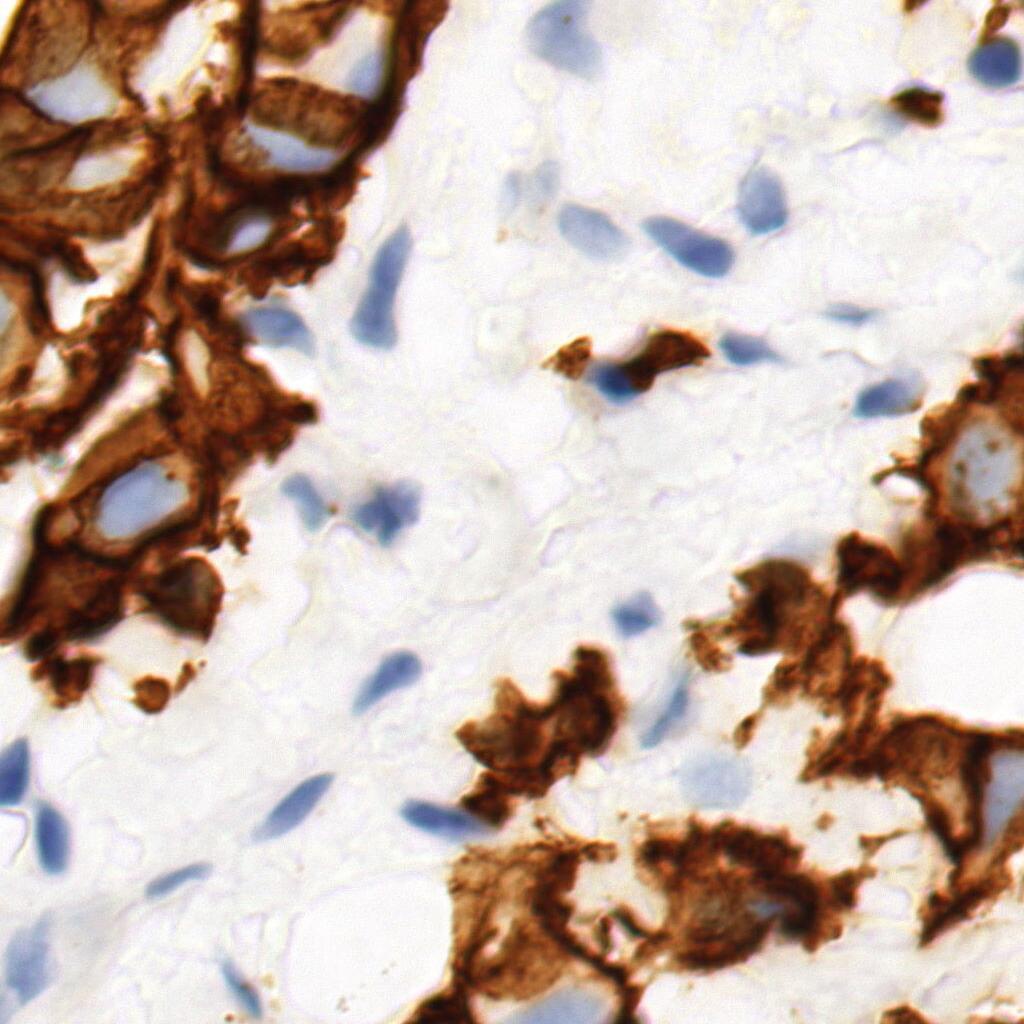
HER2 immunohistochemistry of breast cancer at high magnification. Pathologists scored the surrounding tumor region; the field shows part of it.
The region scores 3+, which is positive.